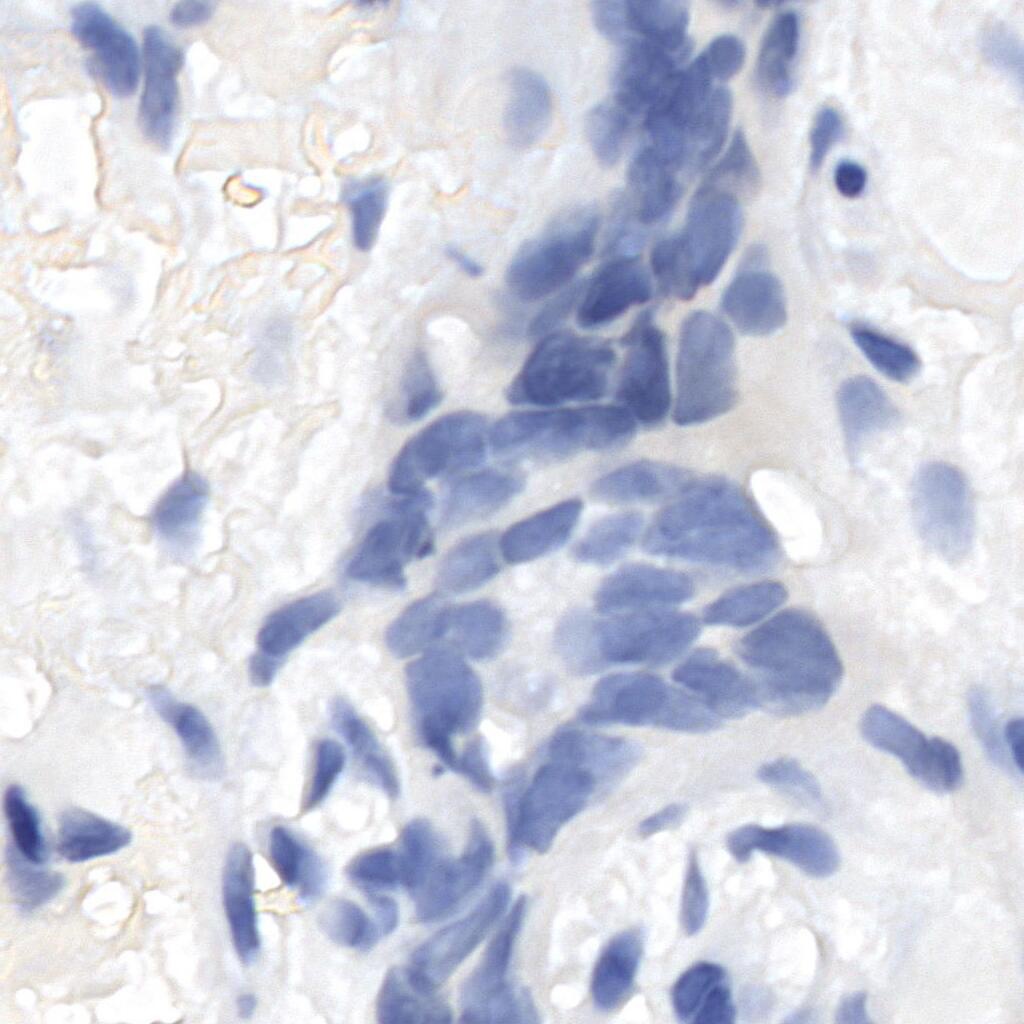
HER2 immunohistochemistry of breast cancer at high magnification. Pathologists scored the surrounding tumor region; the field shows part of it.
HER2 score of the region: 0, negative.